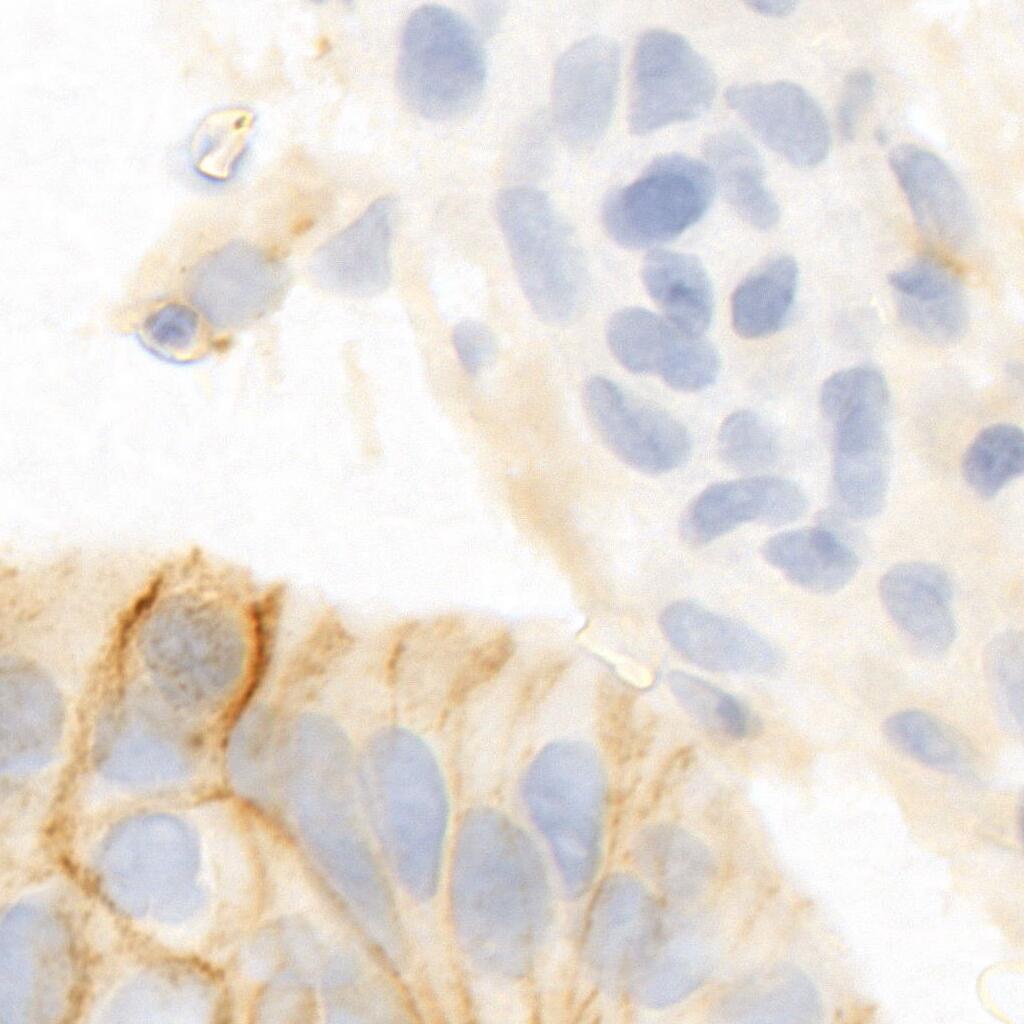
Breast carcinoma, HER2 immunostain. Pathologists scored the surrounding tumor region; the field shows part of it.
Region's HER2 IHC score: 1+
Interpretation: negative